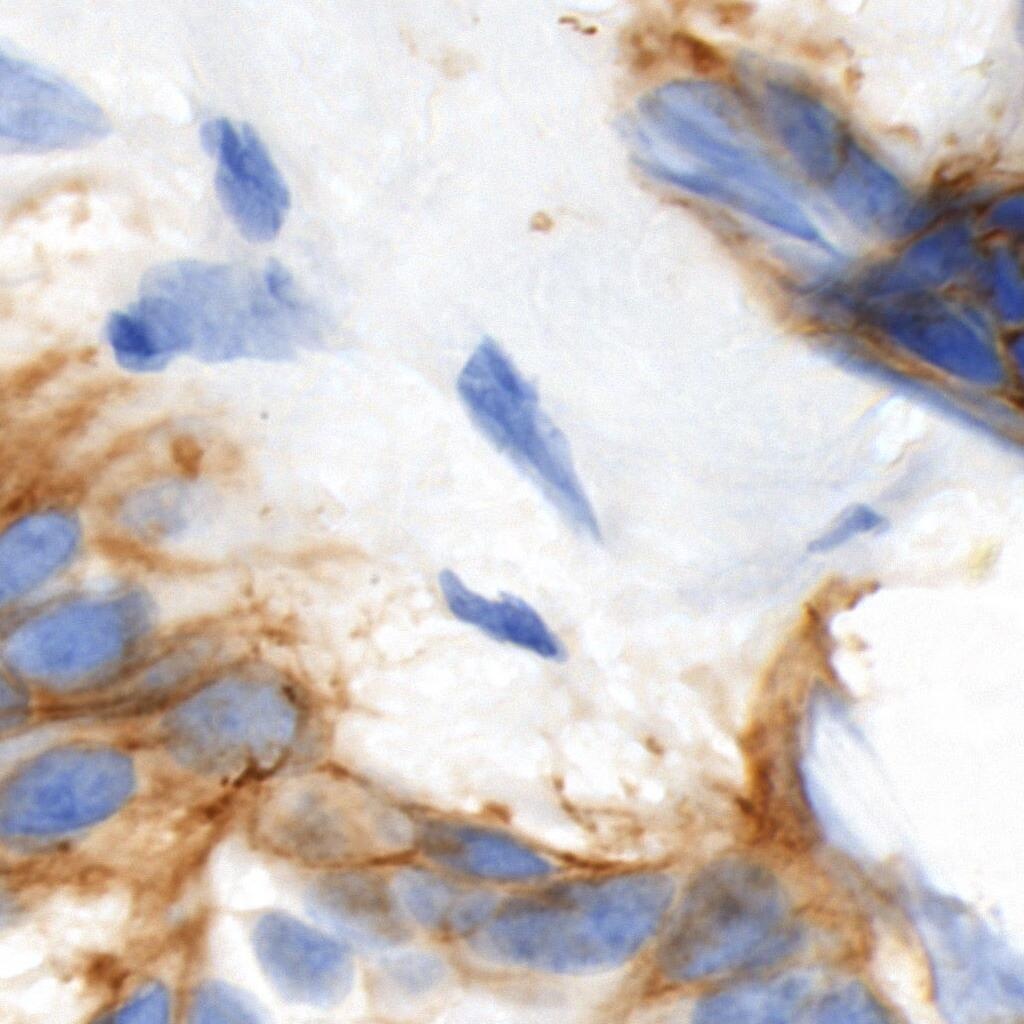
Immunostain for HER2 (ERBB2) on breast carcinoma, high-power view.
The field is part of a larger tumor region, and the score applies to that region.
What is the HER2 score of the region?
IHC score of the tumor region: 2+, equivocal.